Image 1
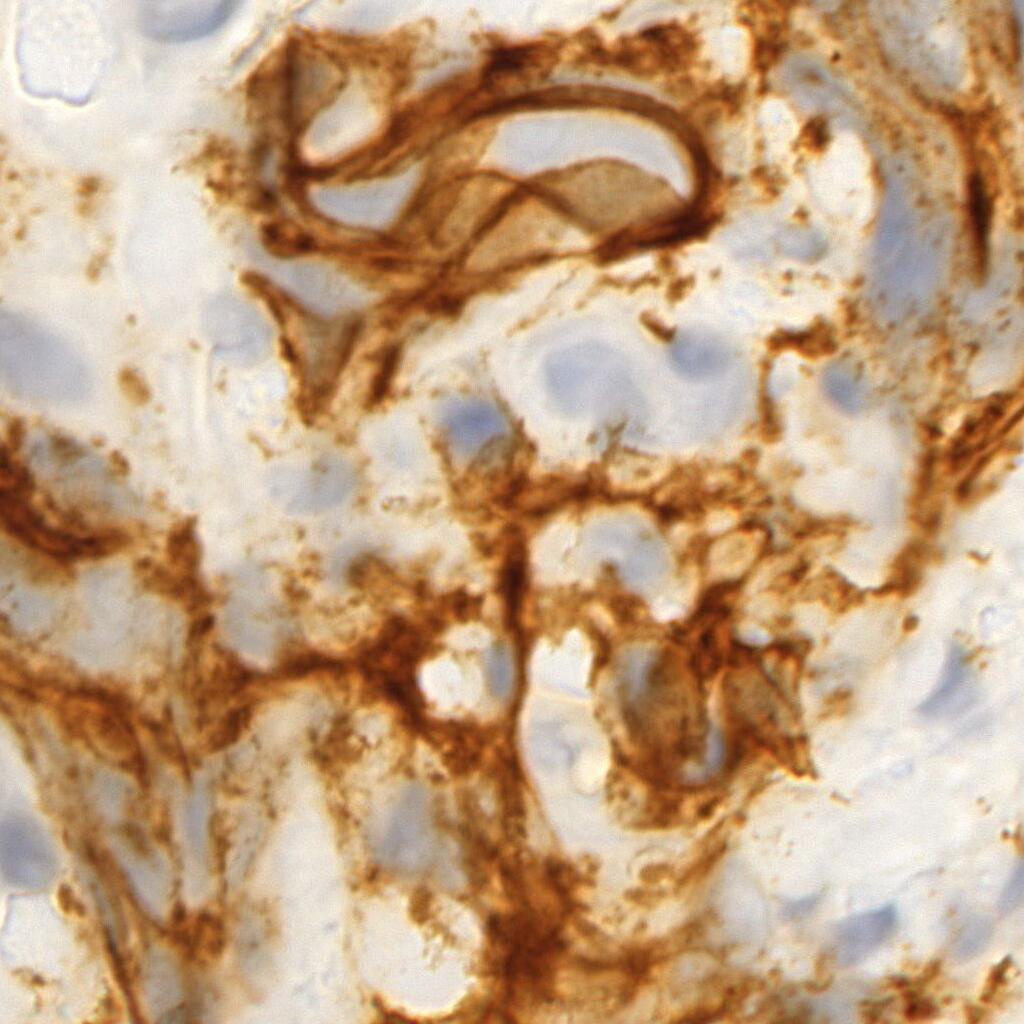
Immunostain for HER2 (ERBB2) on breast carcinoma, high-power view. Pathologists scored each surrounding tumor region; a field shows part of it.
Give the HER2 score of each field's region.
HER2 score of the region: 3+, positive. This score means intense, complete circumferential membrane staining in over 10% of tumor cells. One field does not decide a patient's score, which is read over all tumor cells in the specimen.
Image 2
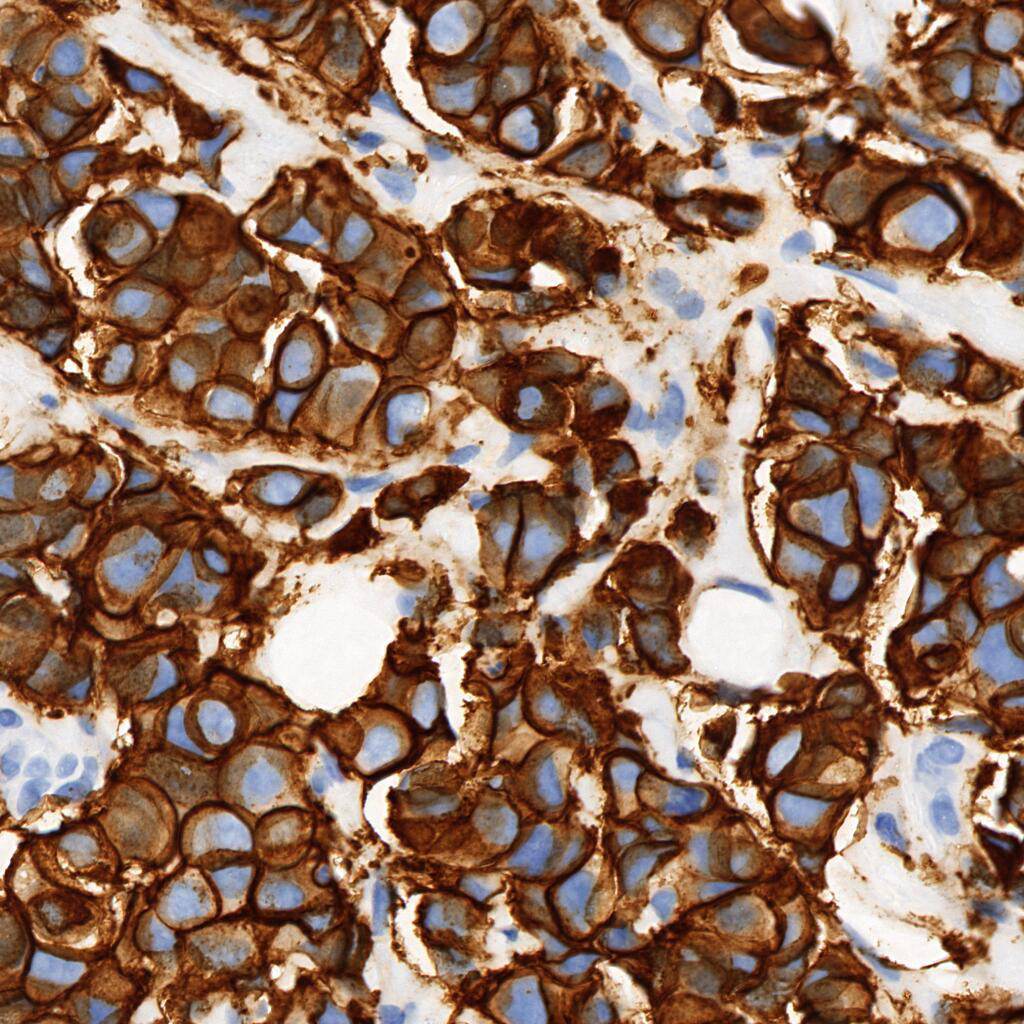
IHC score of the tumor region: 3+, positive. This score means intense, complete circumferential membrane staining in over 10% of tumor cells.